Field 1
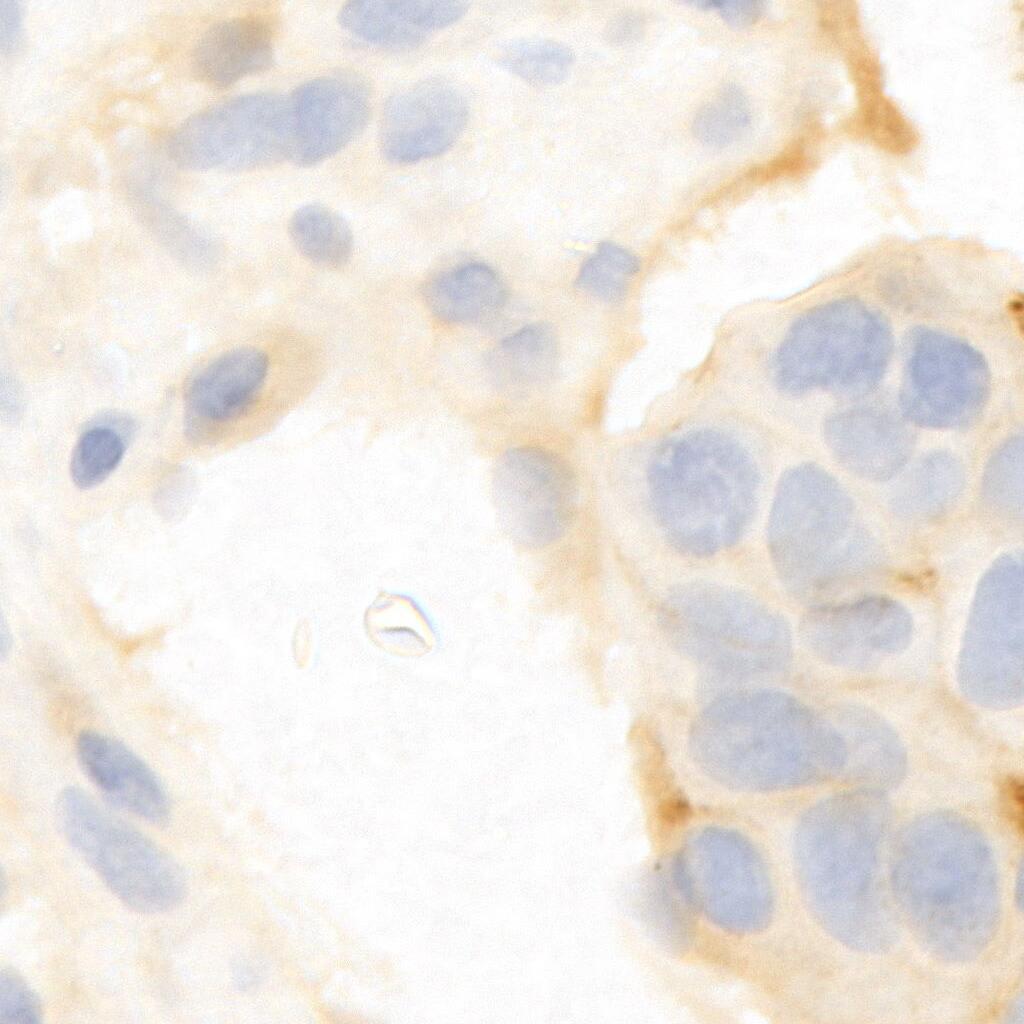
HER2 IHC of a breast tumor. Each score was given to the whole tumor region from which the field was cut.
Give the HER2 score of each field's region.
Region's HER2 IHC score: 1+, negative. This score means faint or weak, incomplete membrane staining.
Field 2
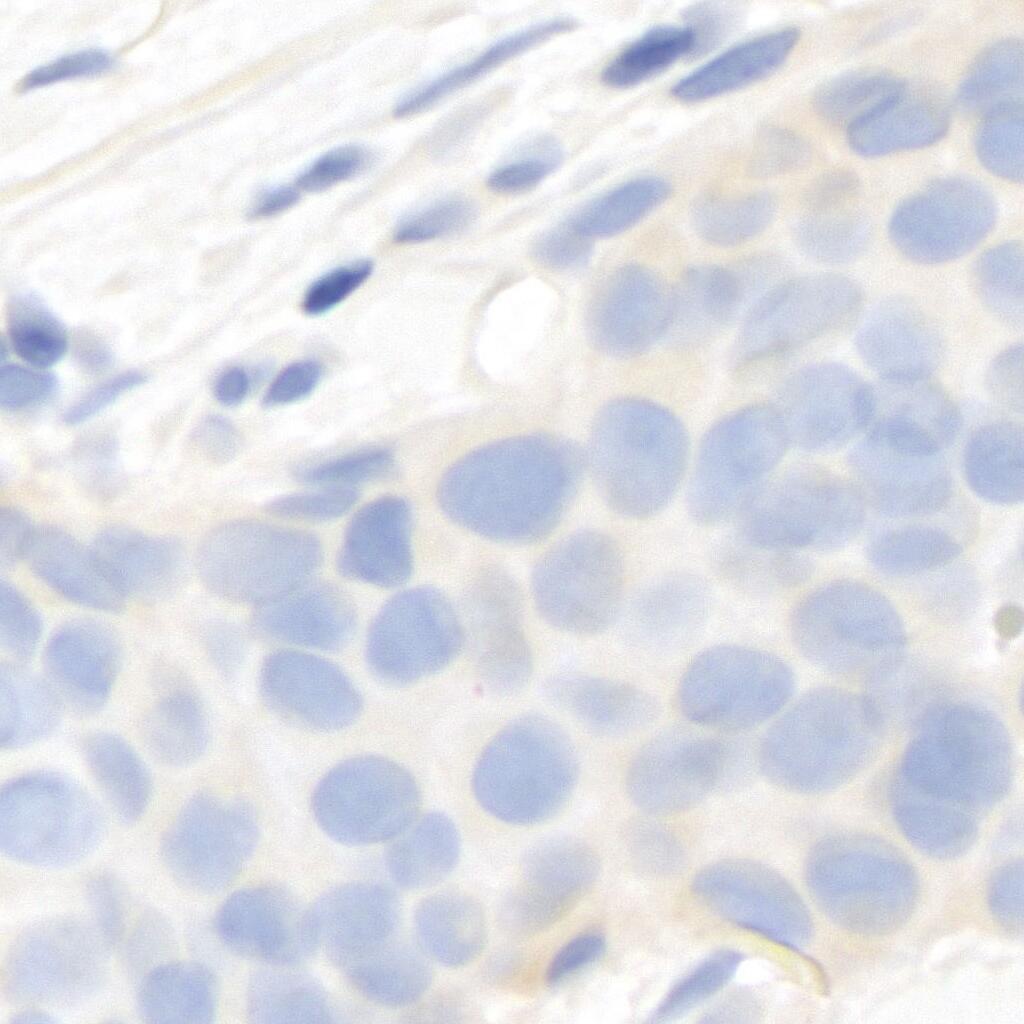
HER2 score of the region: 0, negative.
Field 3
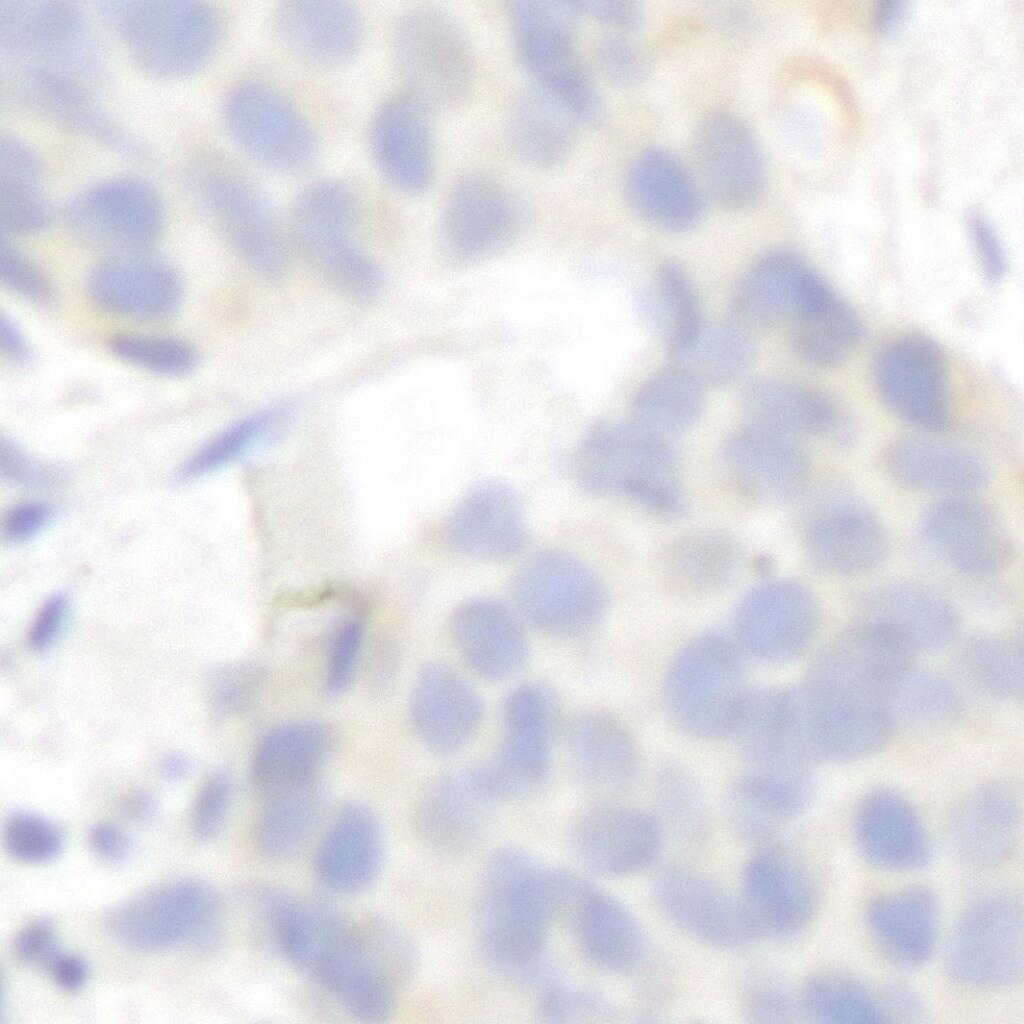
Region's HER2 IHC score: 0 (negative).
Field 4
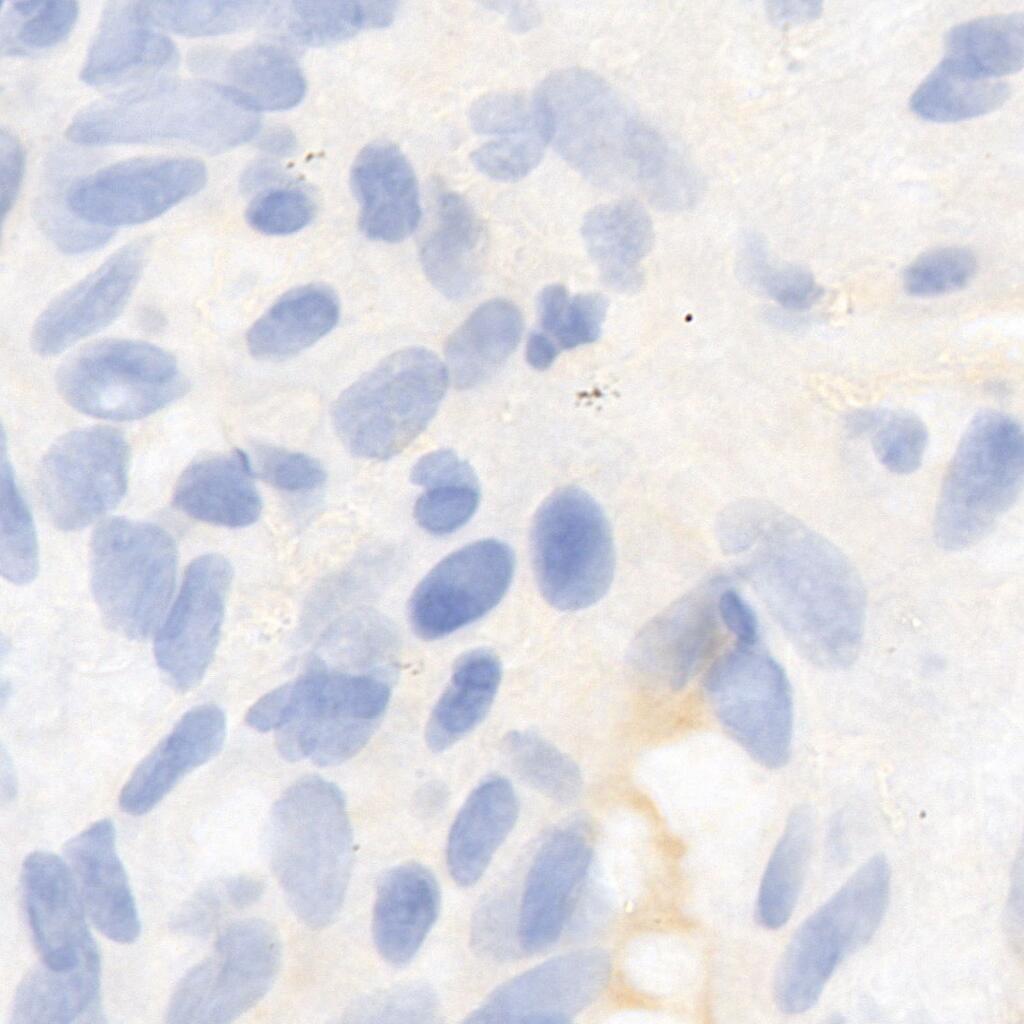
HER2 score of the region: 0, negative.